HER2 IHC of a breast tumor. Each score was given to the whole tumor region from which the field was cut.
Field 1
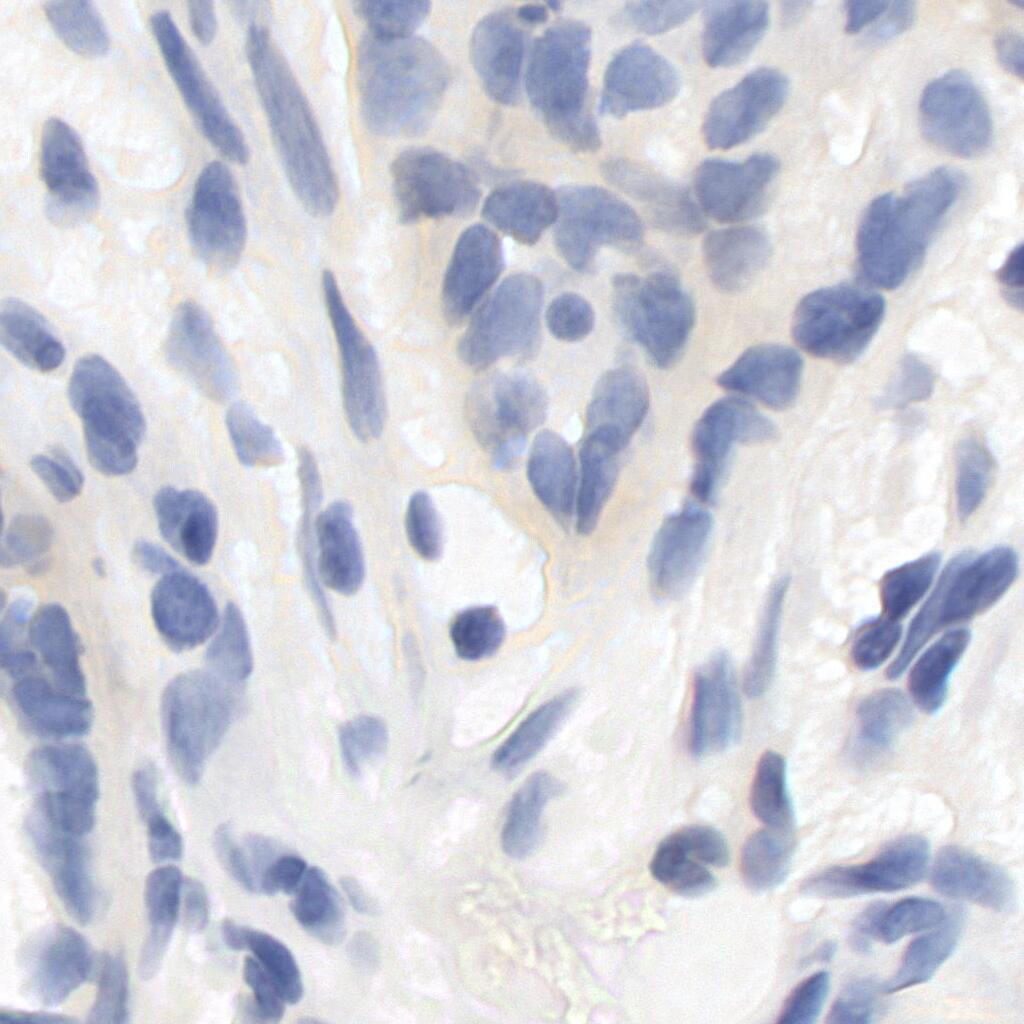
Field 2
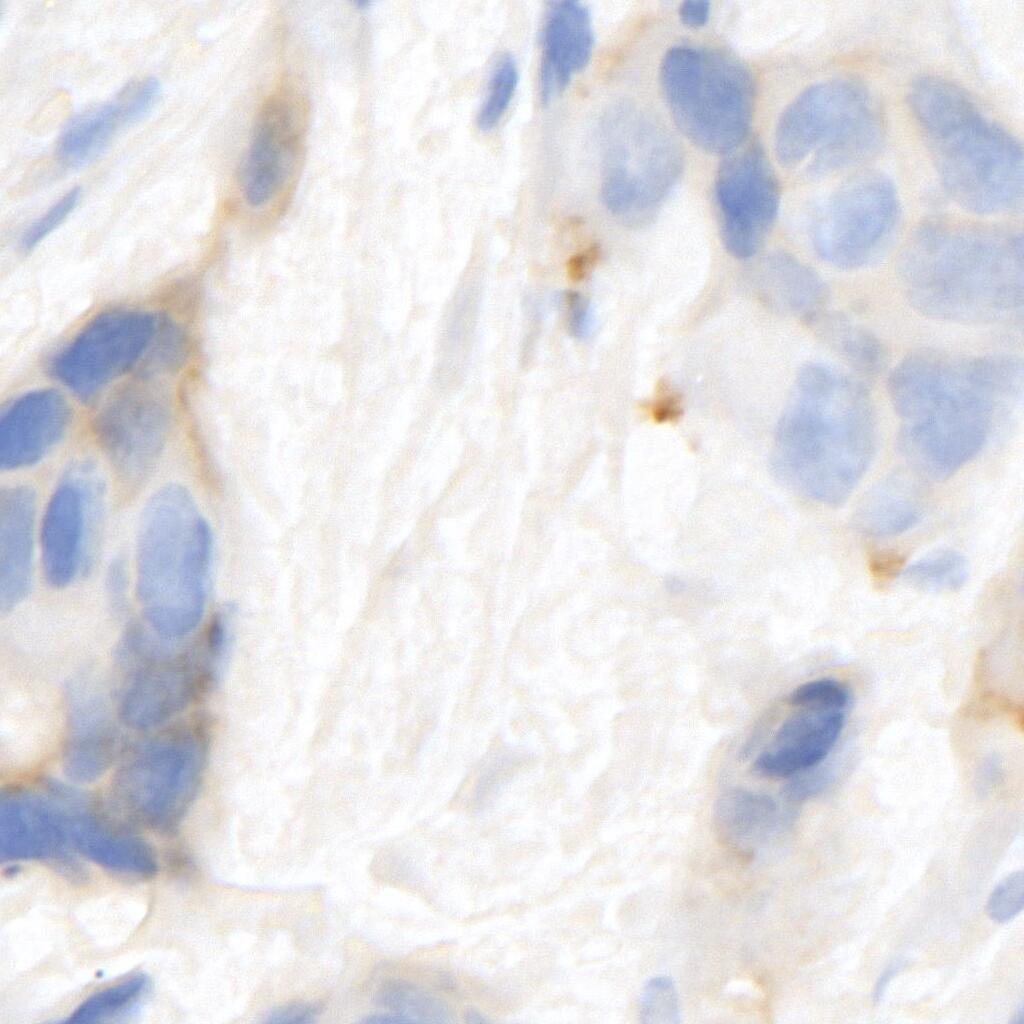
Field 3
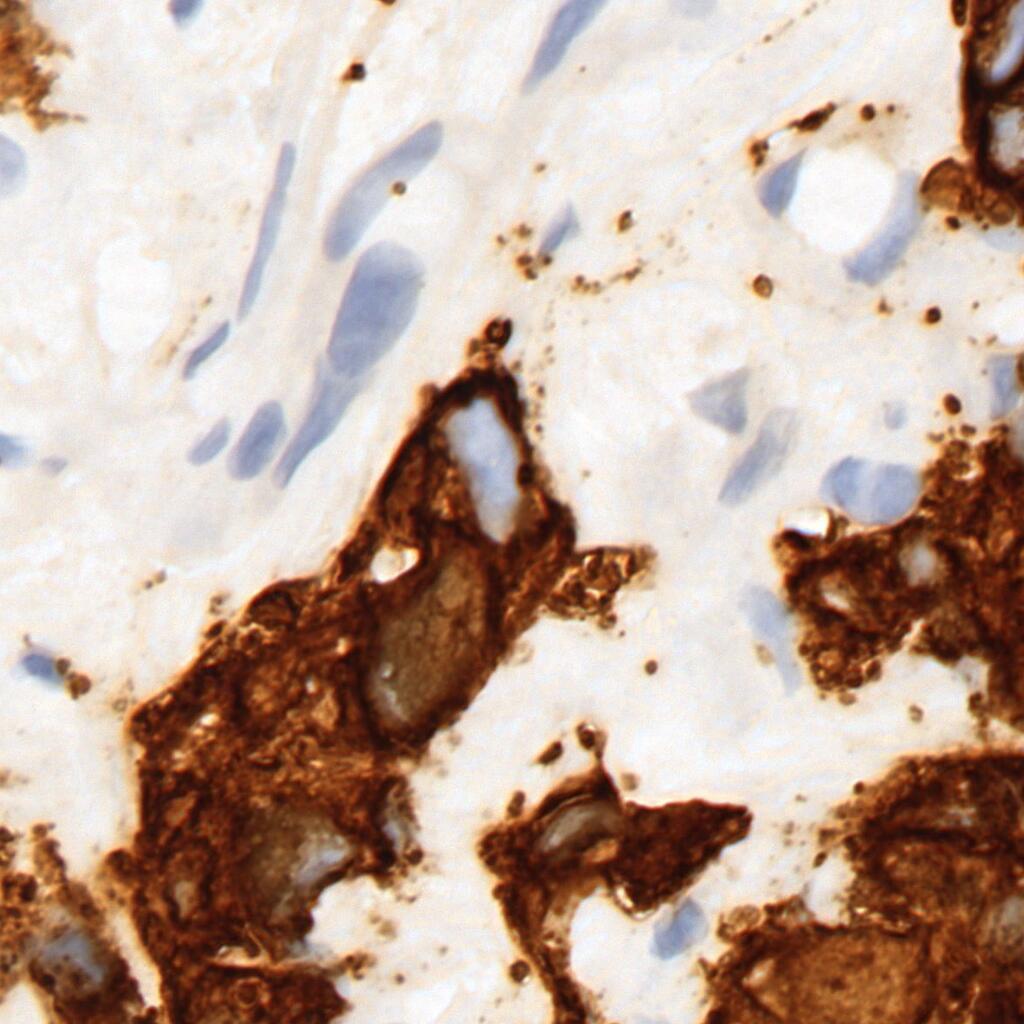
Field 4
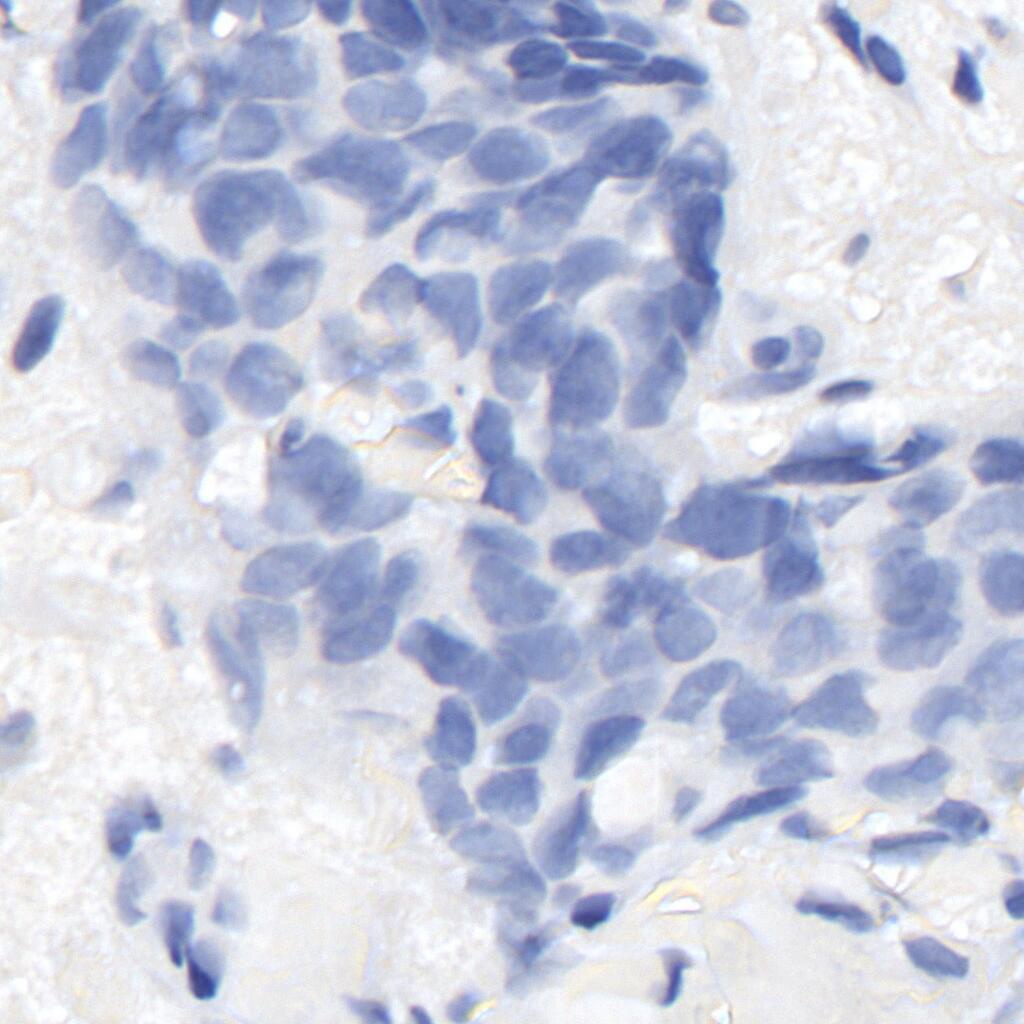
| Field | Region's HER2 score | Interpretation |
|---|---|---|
| 1 | 0 | negative |
| 2 | 1+ | negative |
| 3 | 3+ | positive |
| 4 | 0 | negative |